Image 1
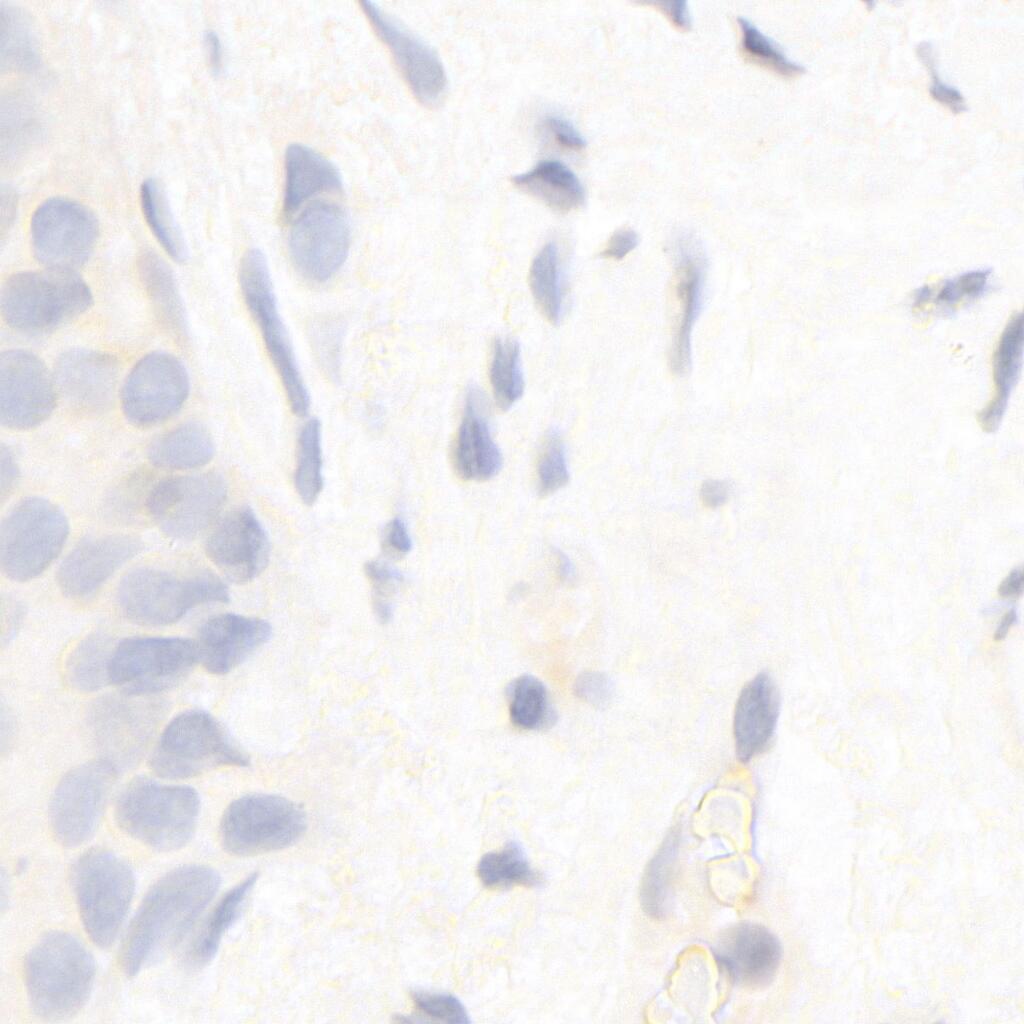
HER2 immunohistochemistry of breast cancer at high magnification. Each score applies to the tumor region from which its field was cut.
The region scores 0, which is negative.
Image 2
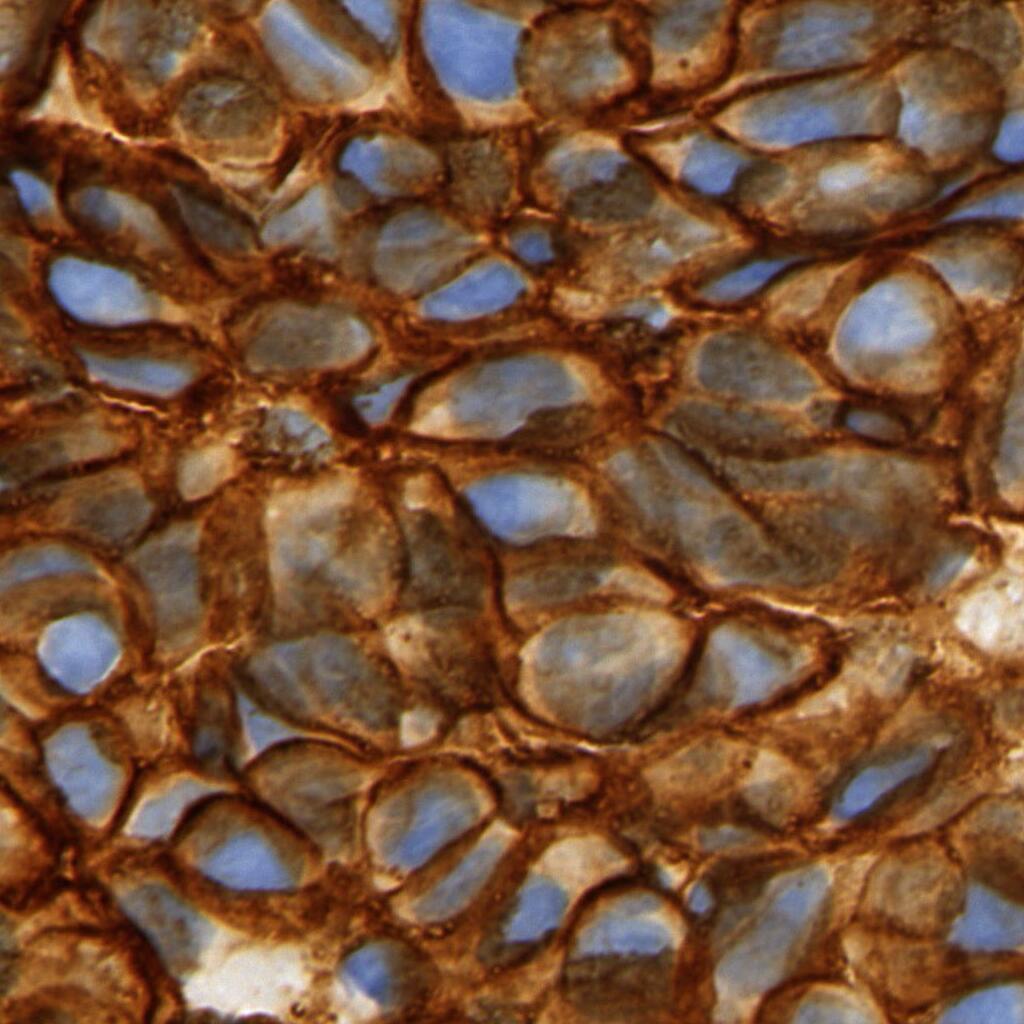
Region's HER2 IHC score: 3+, positive.
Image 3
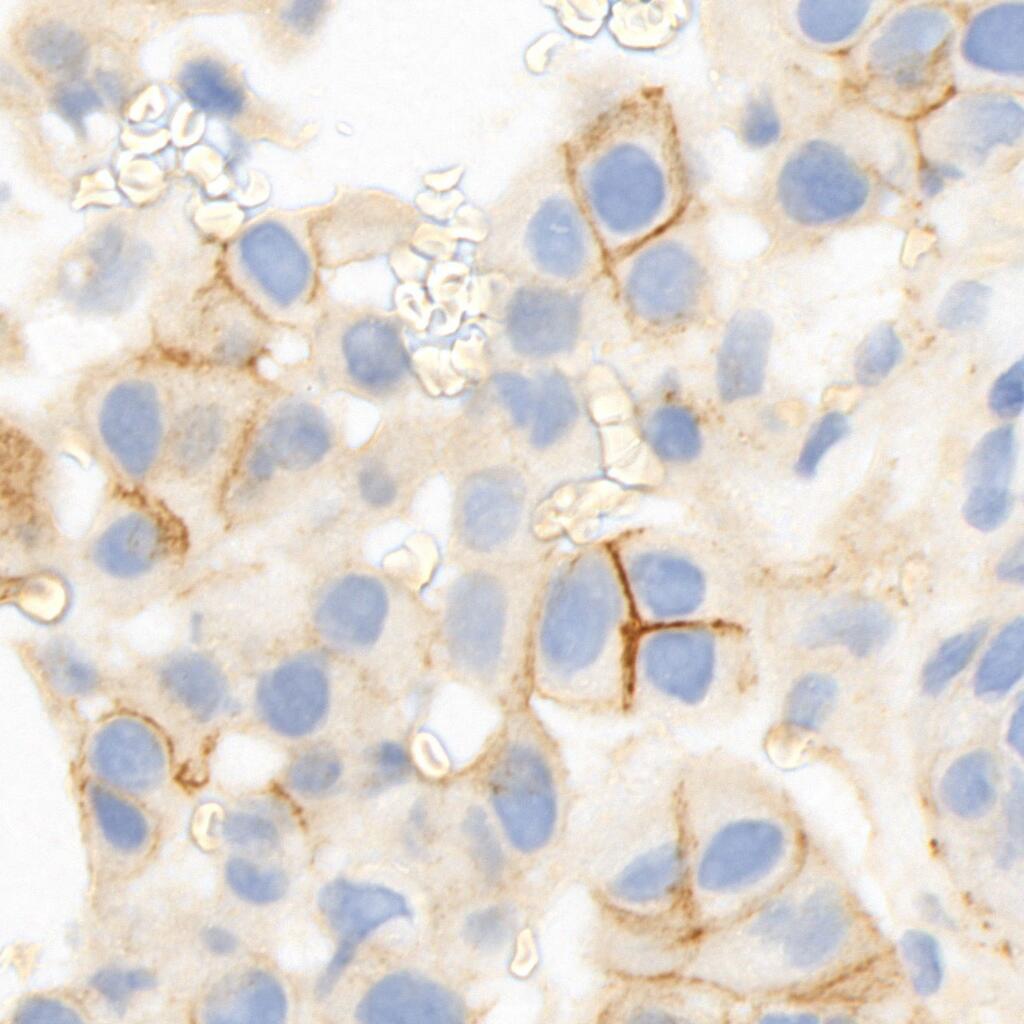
HER2 score of the region: 1+ (negative).